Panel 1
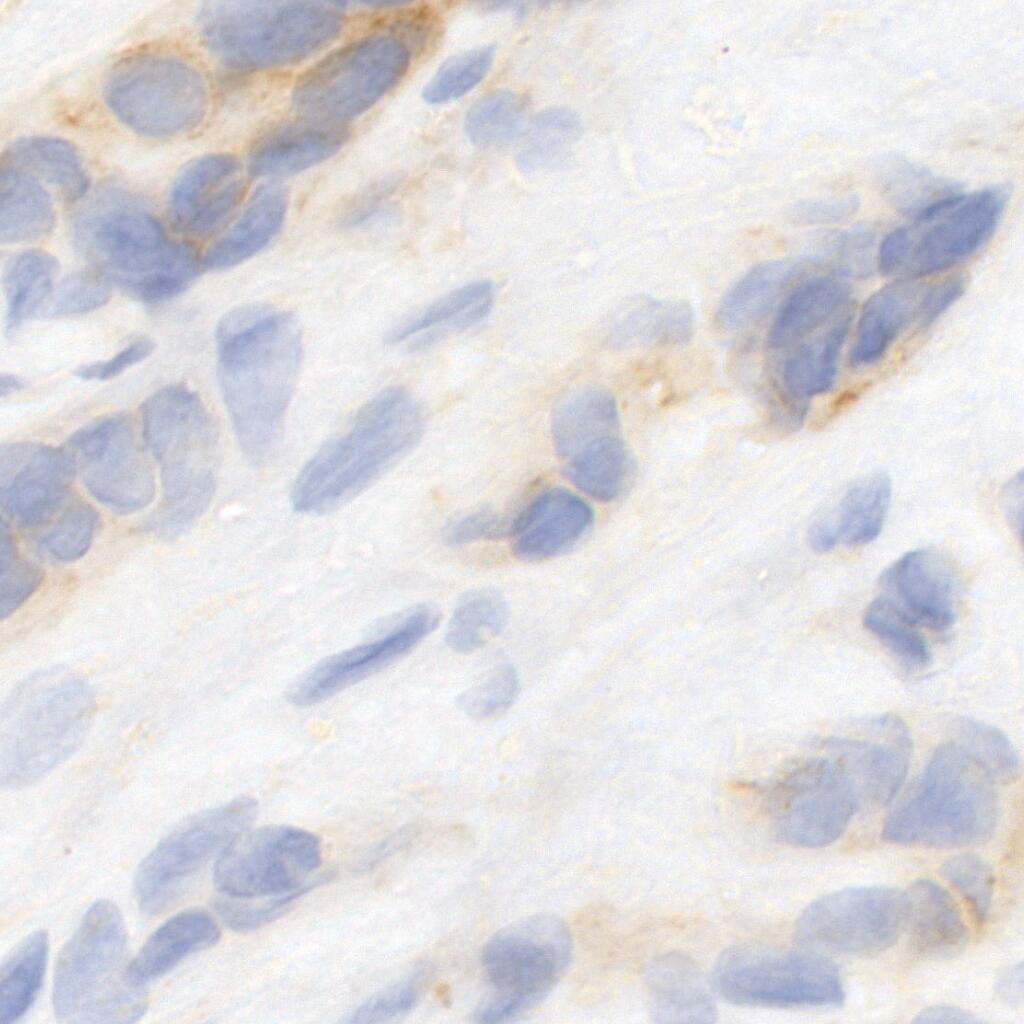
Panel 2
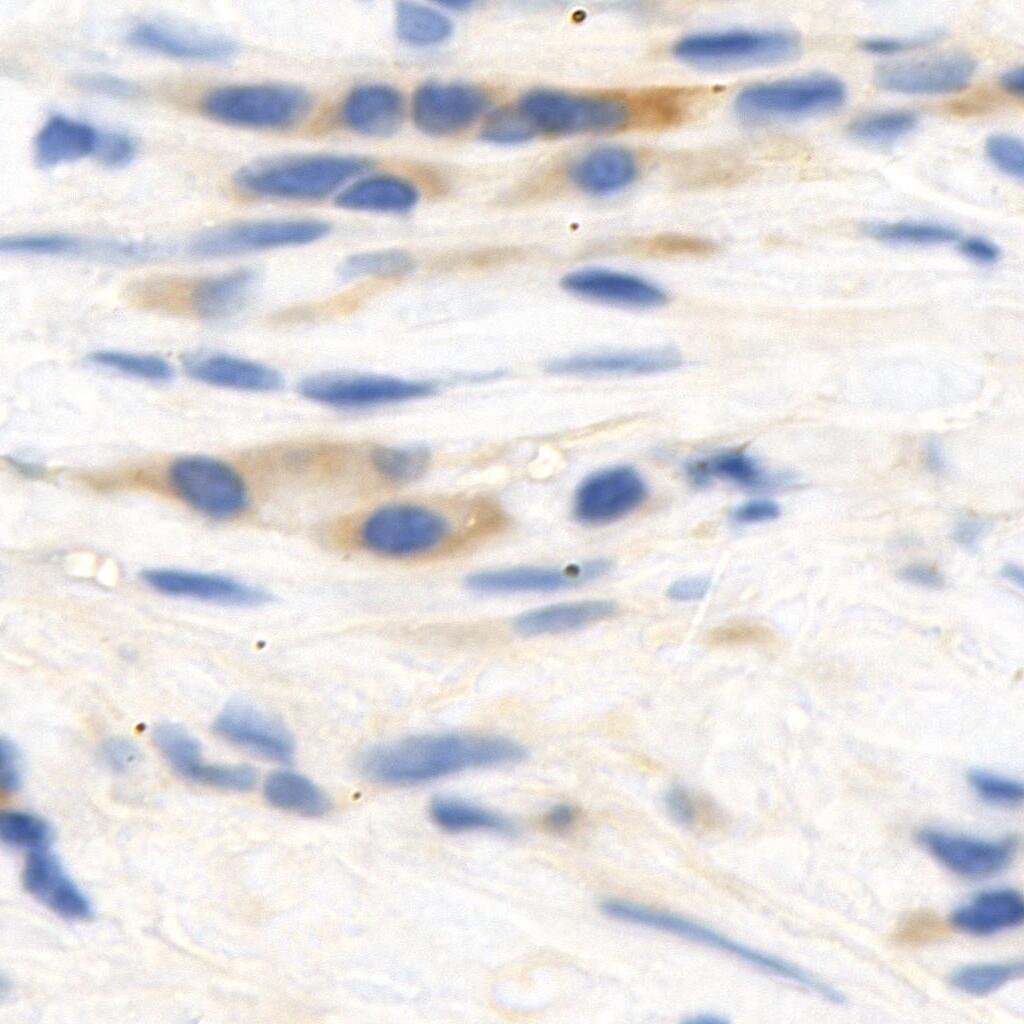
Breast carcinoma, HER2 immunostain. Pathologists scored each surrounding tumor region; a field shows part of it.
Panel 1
{"region_her2_score": "1+", "interpretation": "negative"}
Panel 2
{"region_her2_ihc_score": "0", "interpretation": "negative"}